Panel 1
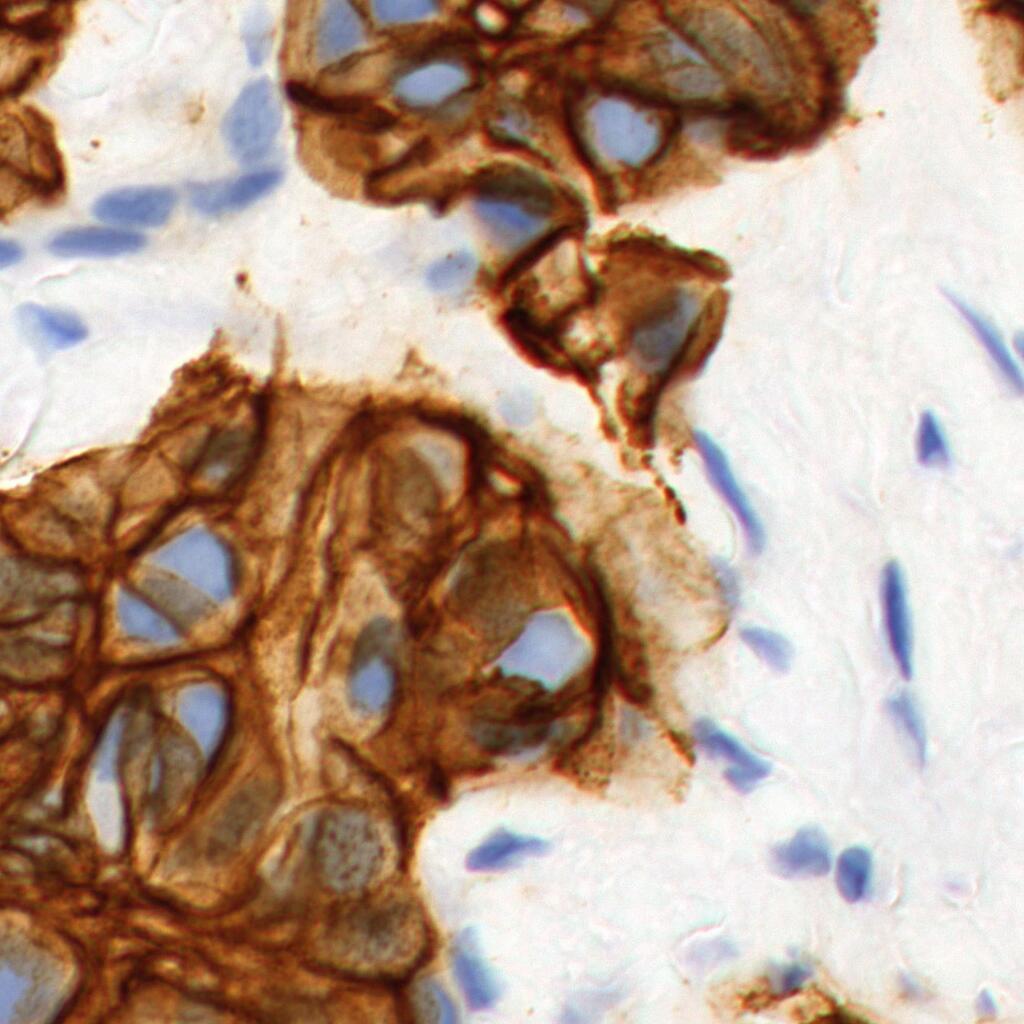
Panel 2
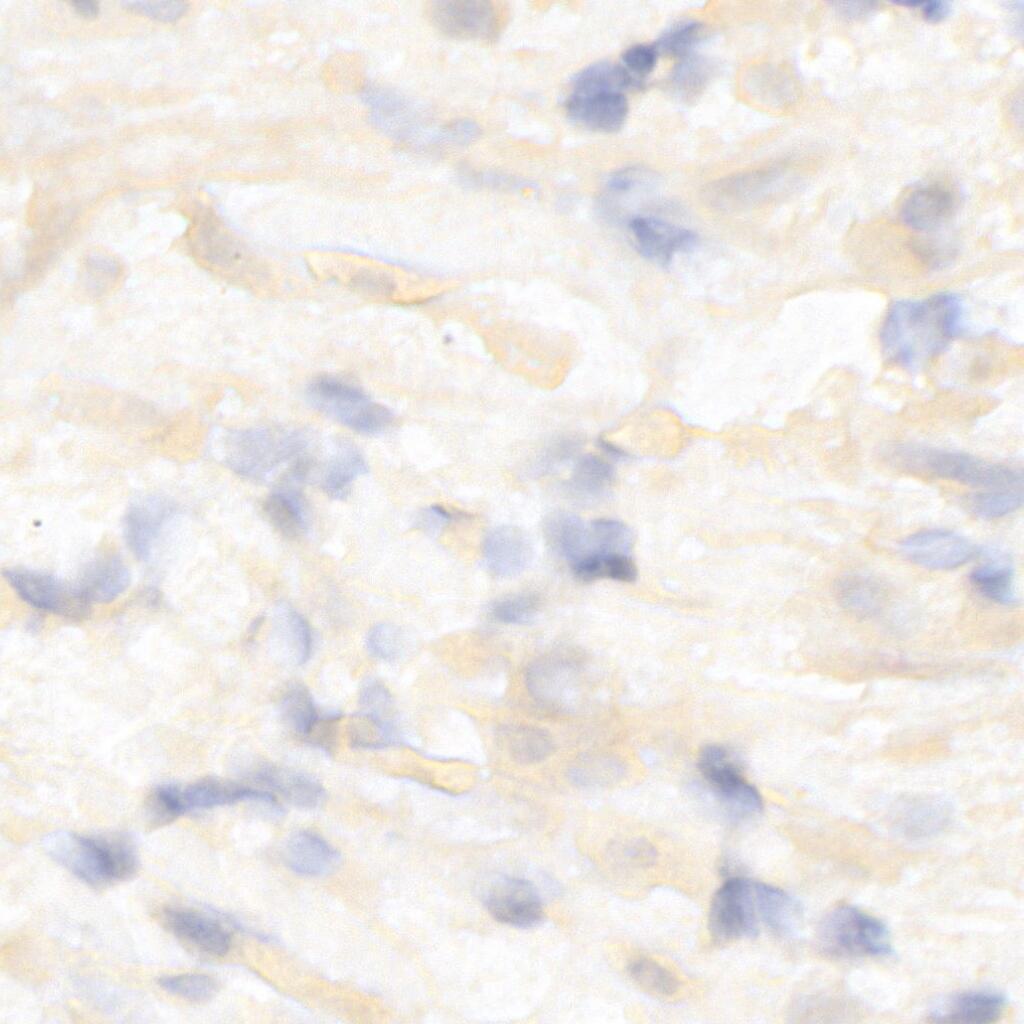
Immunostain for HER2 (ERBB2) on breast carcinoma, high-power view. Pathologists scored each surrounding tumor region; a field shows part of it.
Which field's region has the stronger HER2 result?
The region of Panel 1 (3+) scores higher than the region of Panel 2 (0).
Panel 1: positive.
Panel 2: negative.